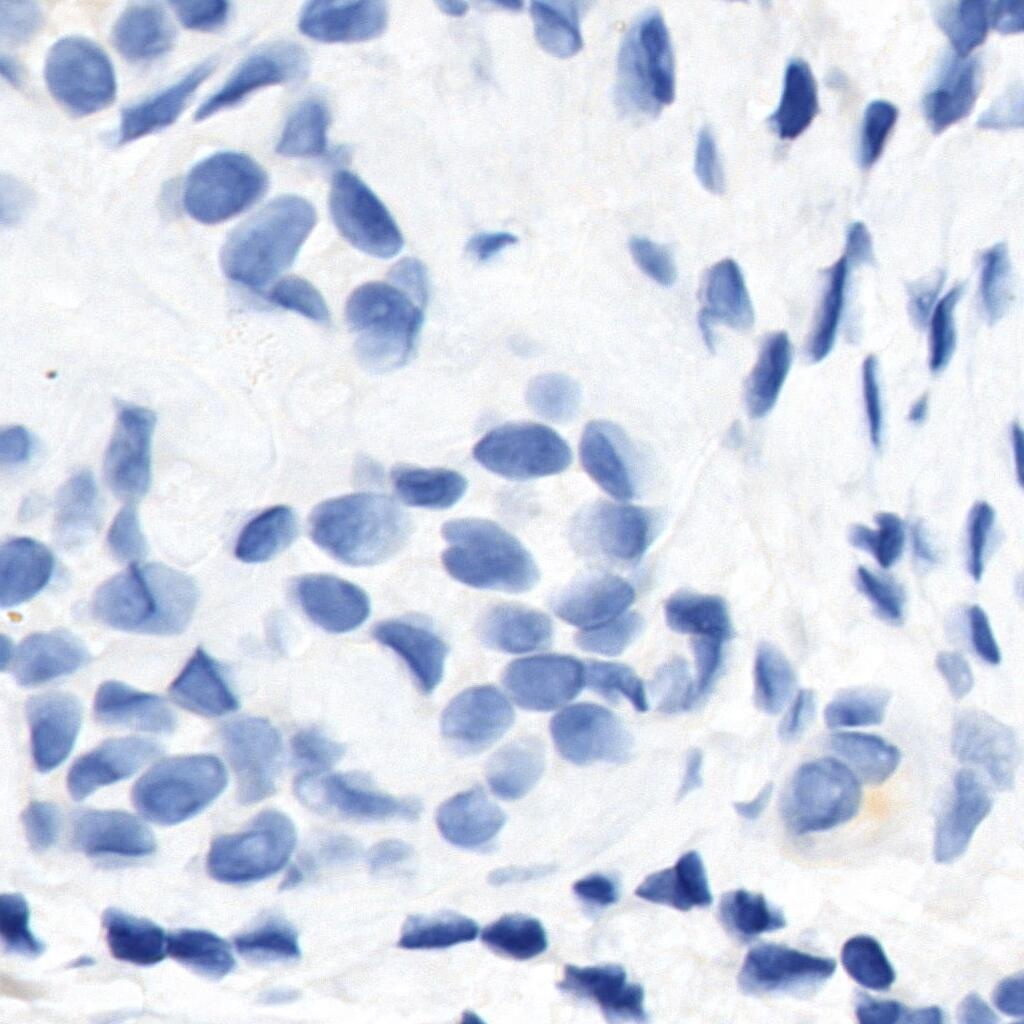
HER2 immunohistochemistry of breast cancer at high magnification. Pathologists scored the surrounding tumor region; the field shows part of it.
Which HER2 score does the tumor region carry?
The region is negative for HER2 by immunohistochemistry (score 0). A patient's HER2 score is read over the whole tumor, not one field.